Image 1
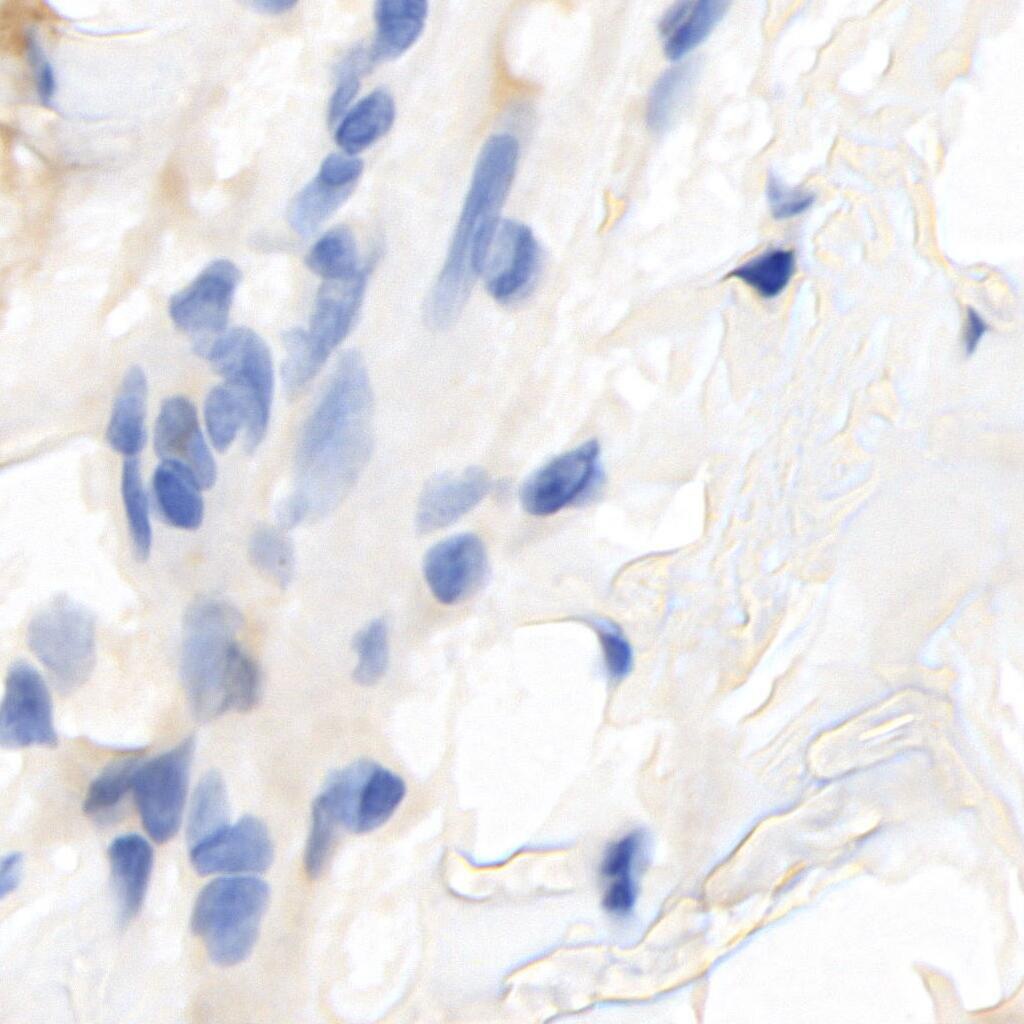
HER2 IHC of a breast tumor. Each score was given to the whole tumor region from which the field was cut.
{"region_her2_ihc_score": "1+", "interpretation": "negative"}
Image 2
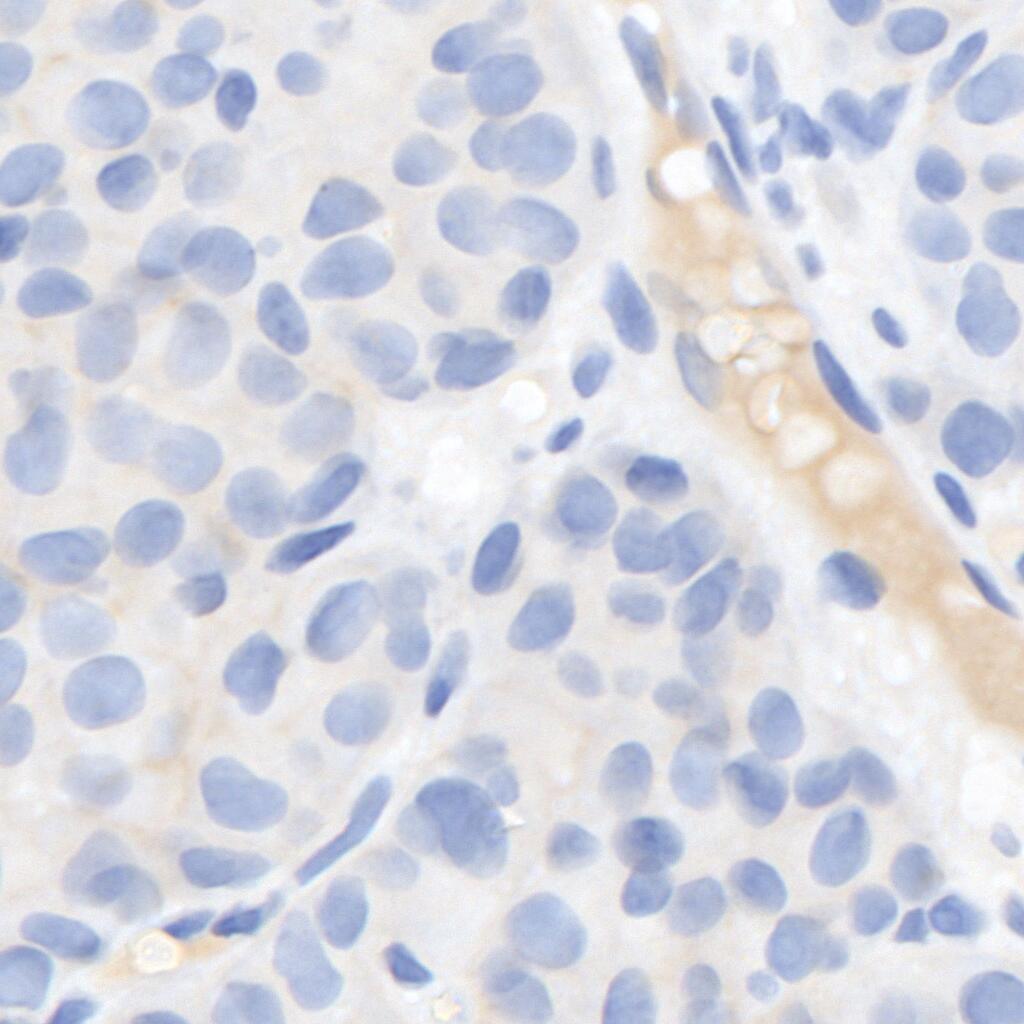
{"region_her2_score": "0", "interpretation": "negative"}